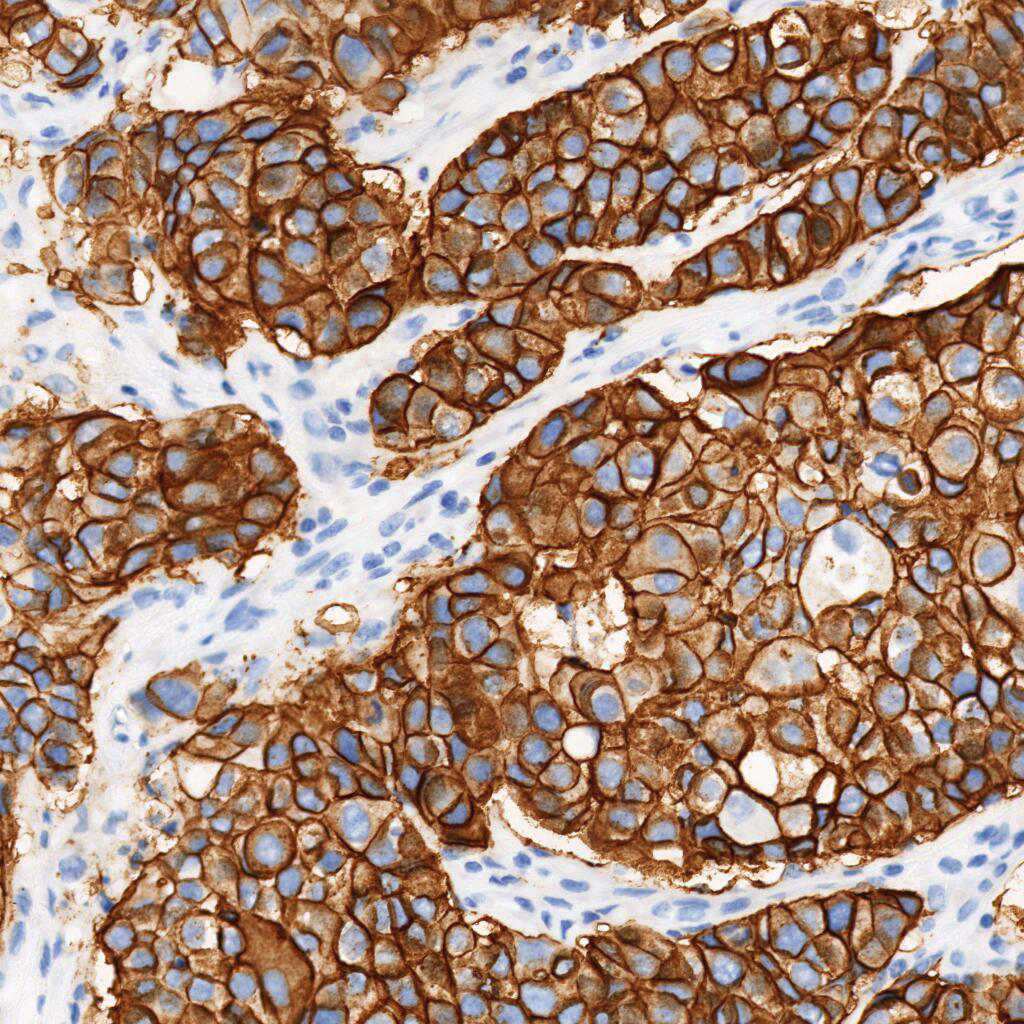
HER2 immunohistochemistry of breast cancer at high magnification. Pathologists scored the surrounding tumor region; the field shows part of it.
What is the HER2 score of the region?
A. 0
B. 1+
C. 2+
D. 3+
D. 3+